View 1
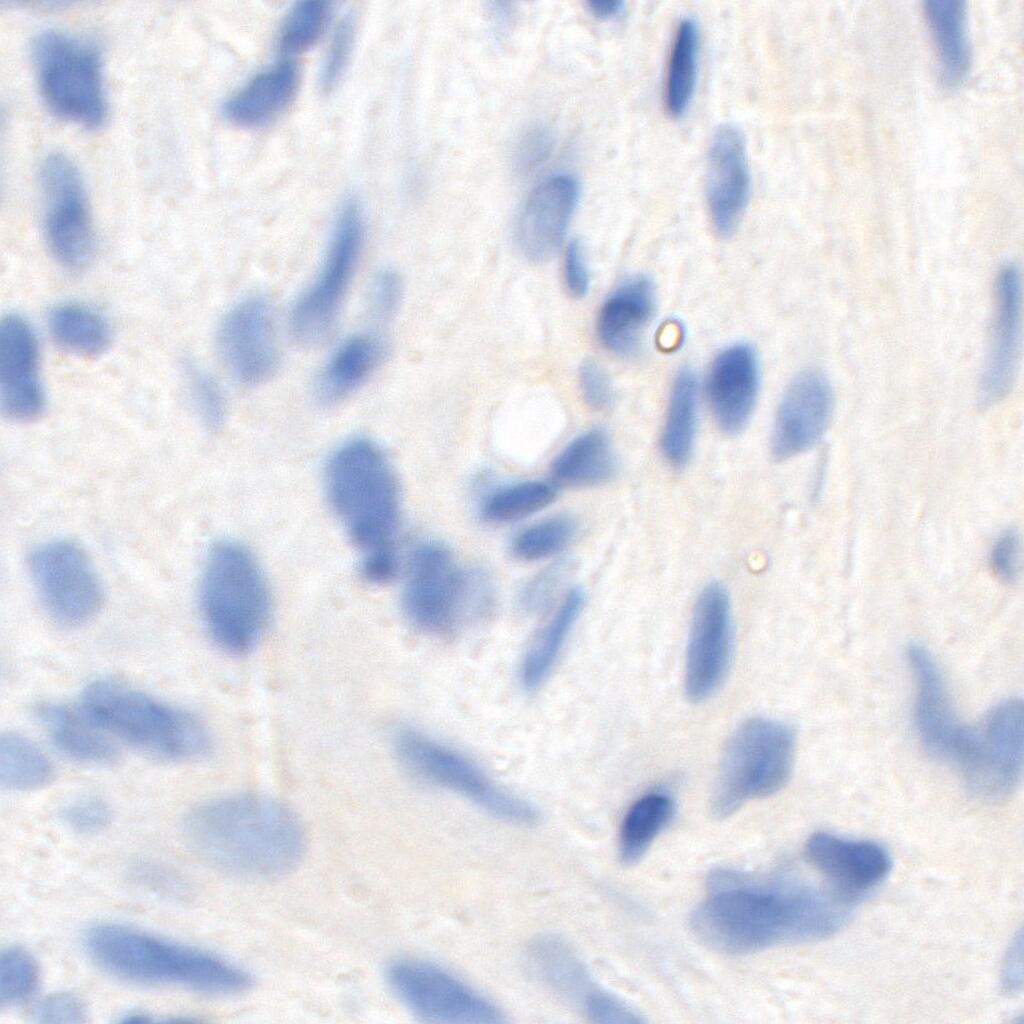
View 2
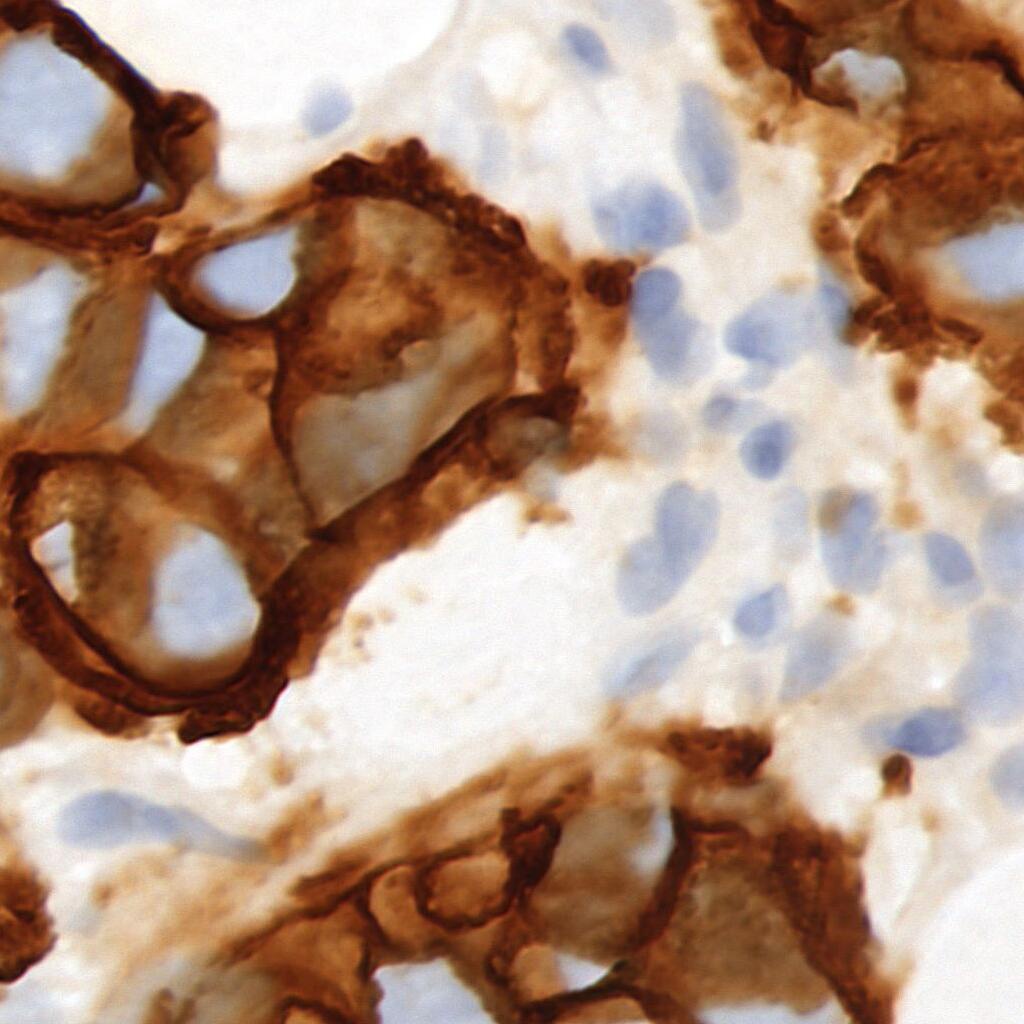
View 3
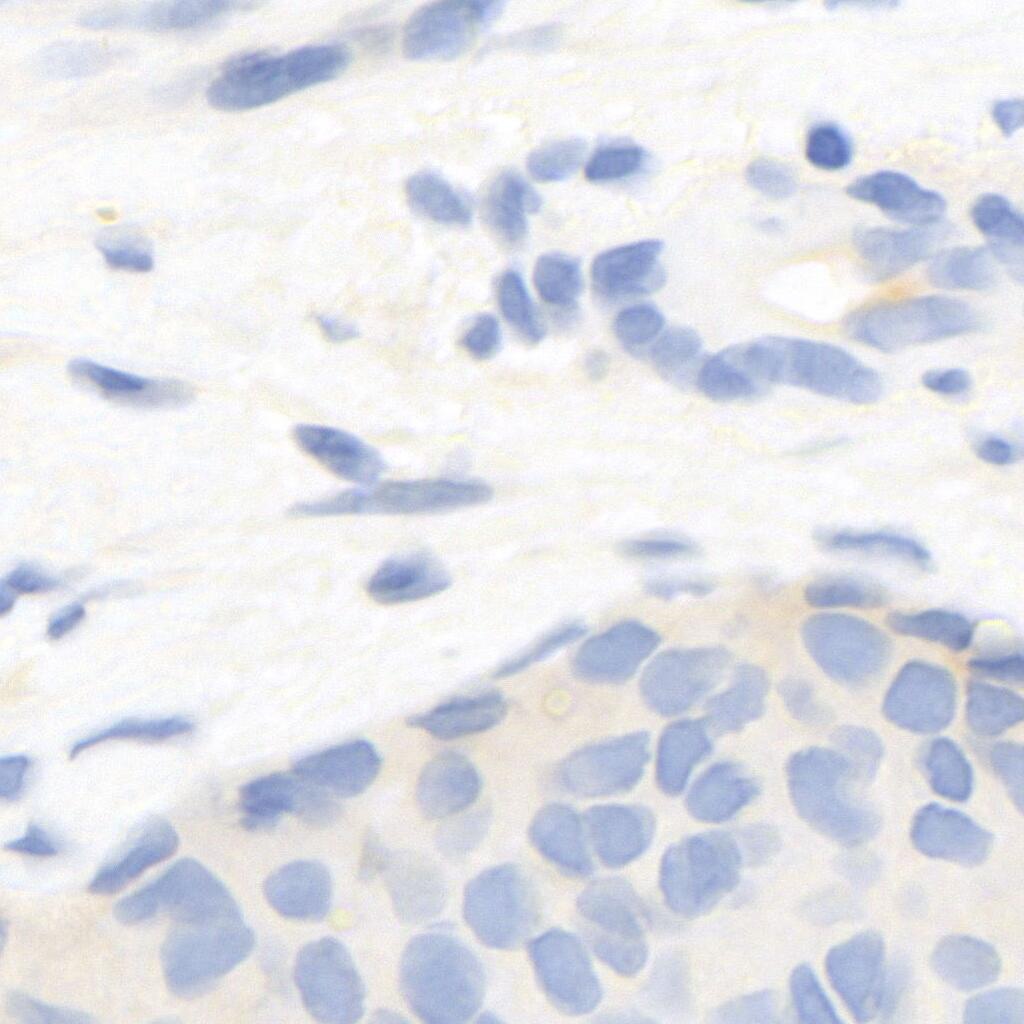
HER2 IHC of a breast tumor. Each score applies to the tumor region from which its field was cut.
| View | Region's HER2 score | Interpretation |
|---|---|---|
| 1 | 0 | negative |
| 2 | 3+ | positive |
| 3 | 0 | negative |